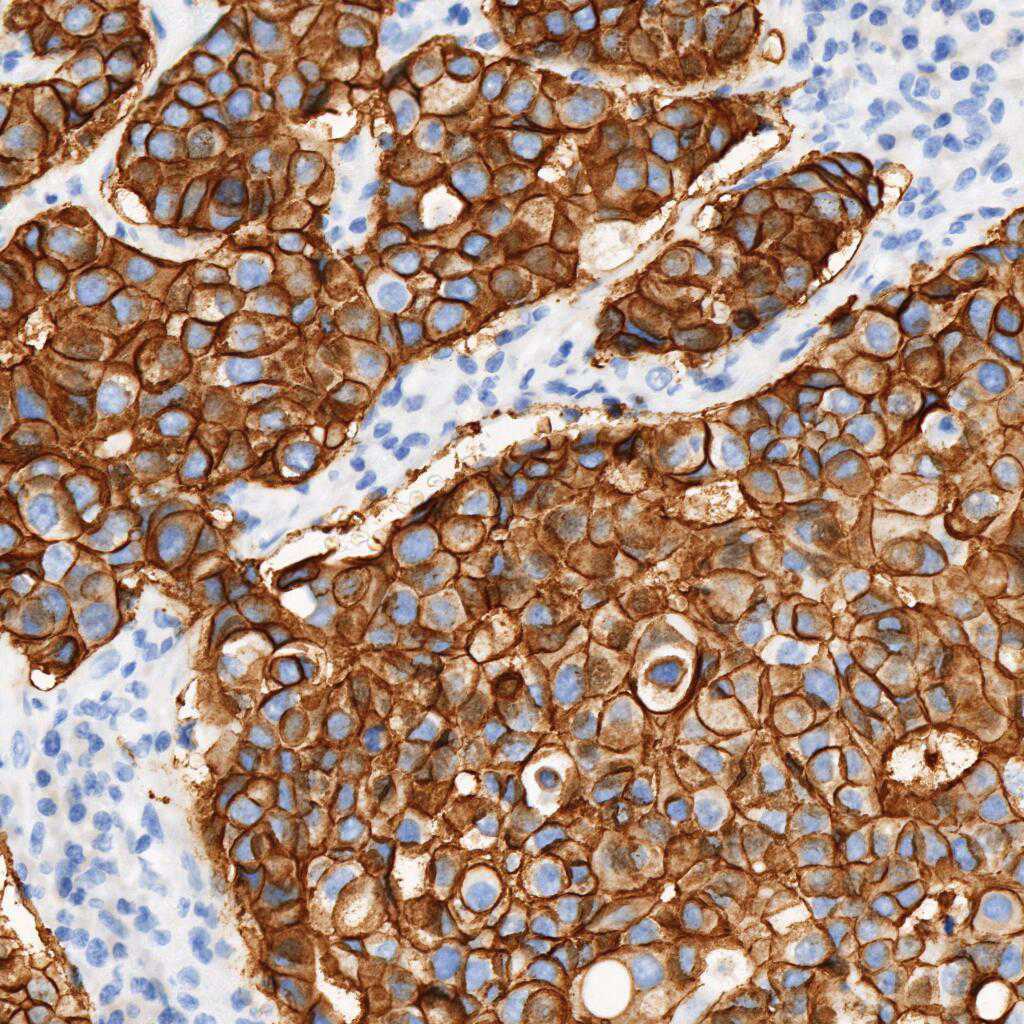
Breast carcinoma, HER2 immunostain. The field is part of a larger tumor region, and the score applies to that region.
{"region_her2_score": "3+", "interpretation": "positive"}